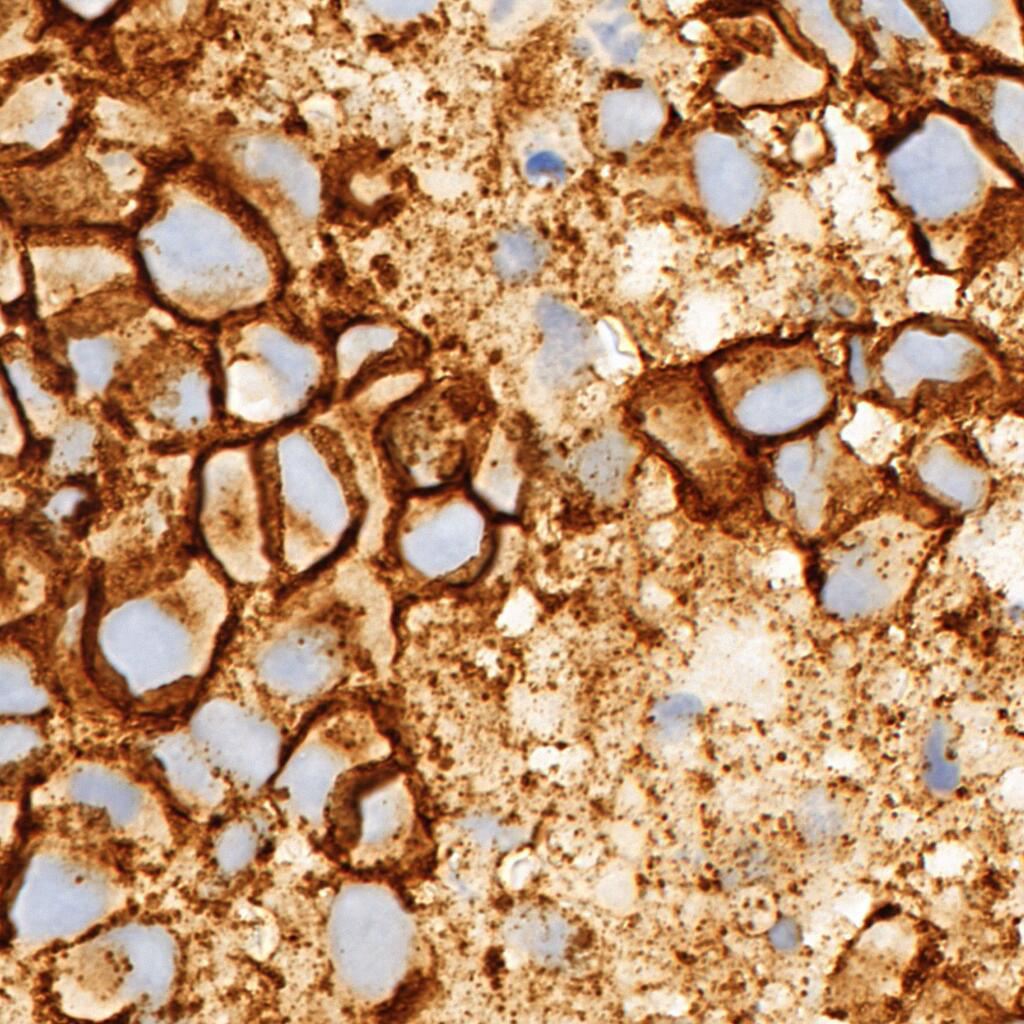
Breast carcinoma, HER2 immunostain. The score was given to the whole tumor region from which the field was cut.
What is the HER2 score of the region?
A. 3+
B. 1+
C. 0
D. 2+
A. 3+